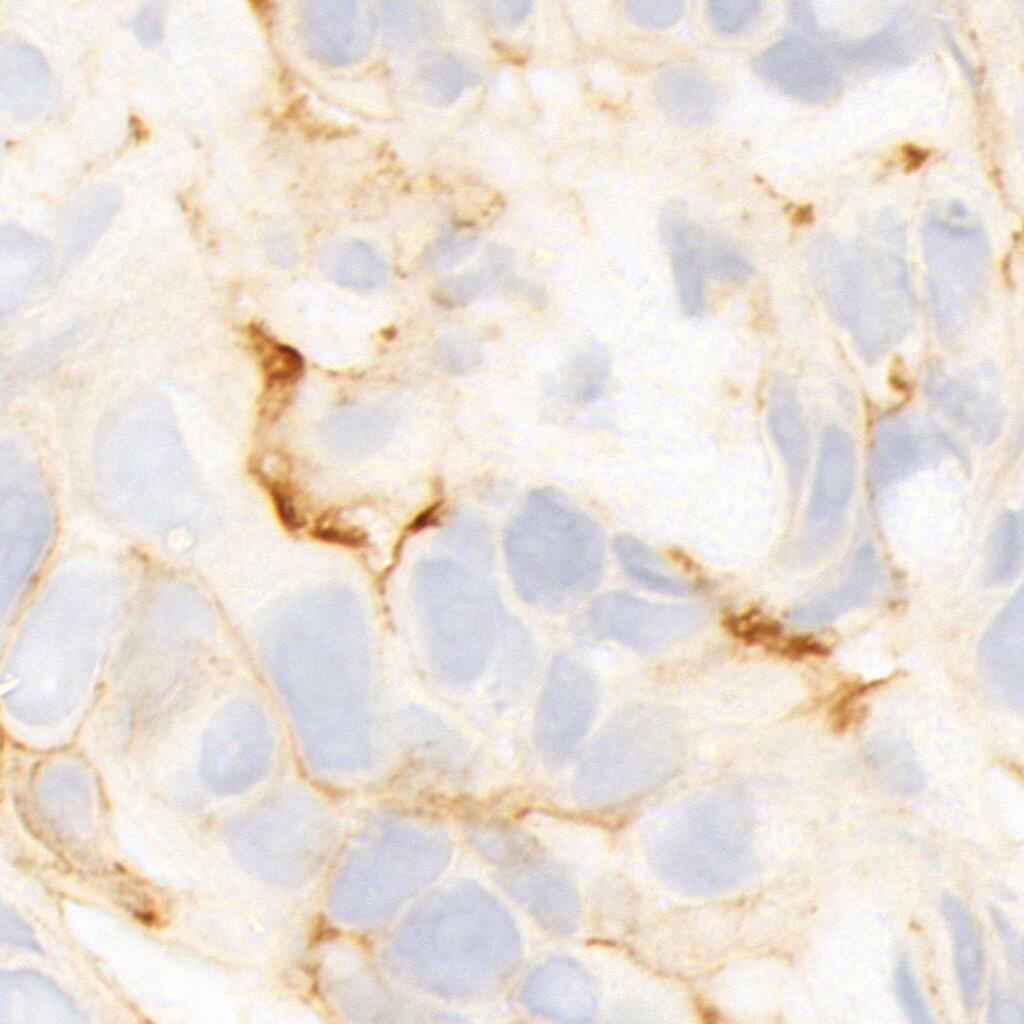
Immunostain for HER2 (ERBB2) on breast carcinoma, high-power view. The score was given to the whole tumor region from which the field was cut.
{"region_her2_ihc_score": "1+", "interpretation": "negative"}